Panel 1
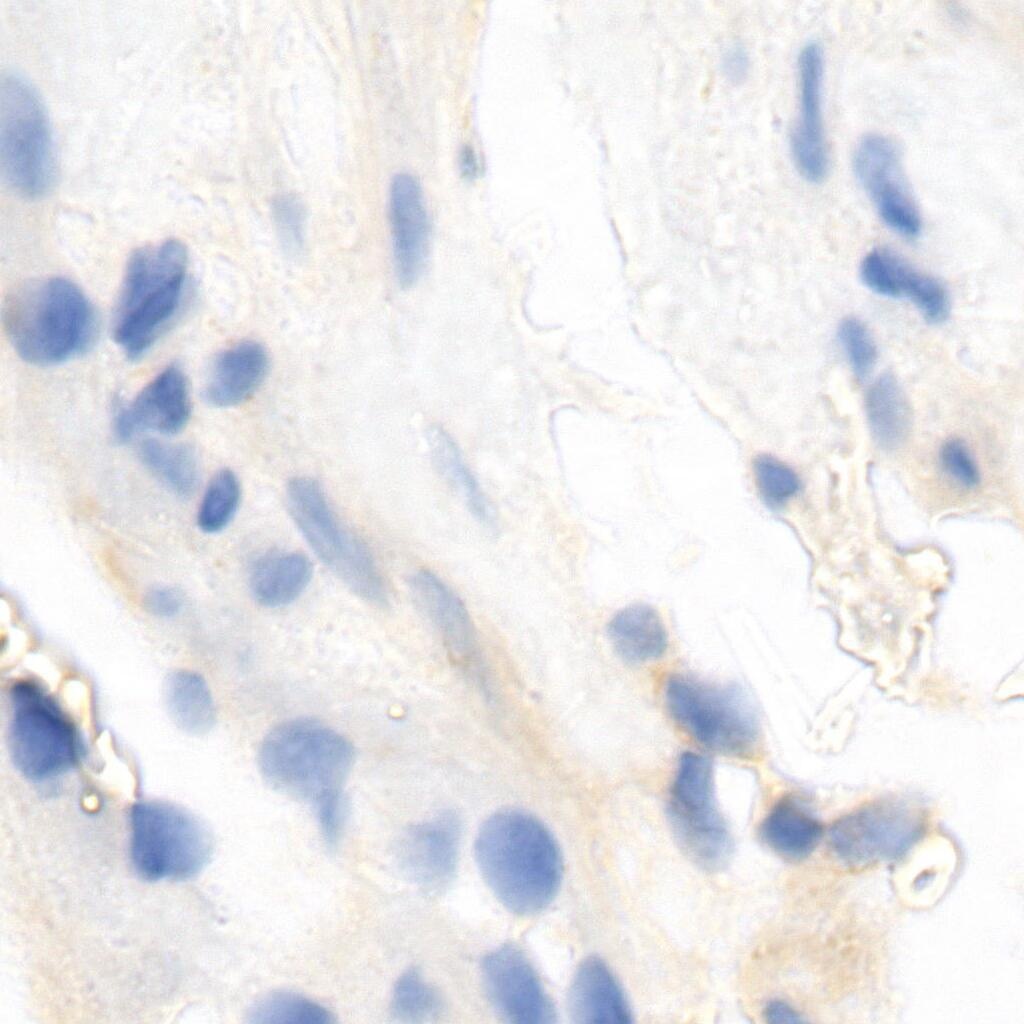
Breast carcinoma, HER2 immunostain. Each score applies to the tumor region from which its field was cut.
Region's HER2 IHC score: 0, negative.
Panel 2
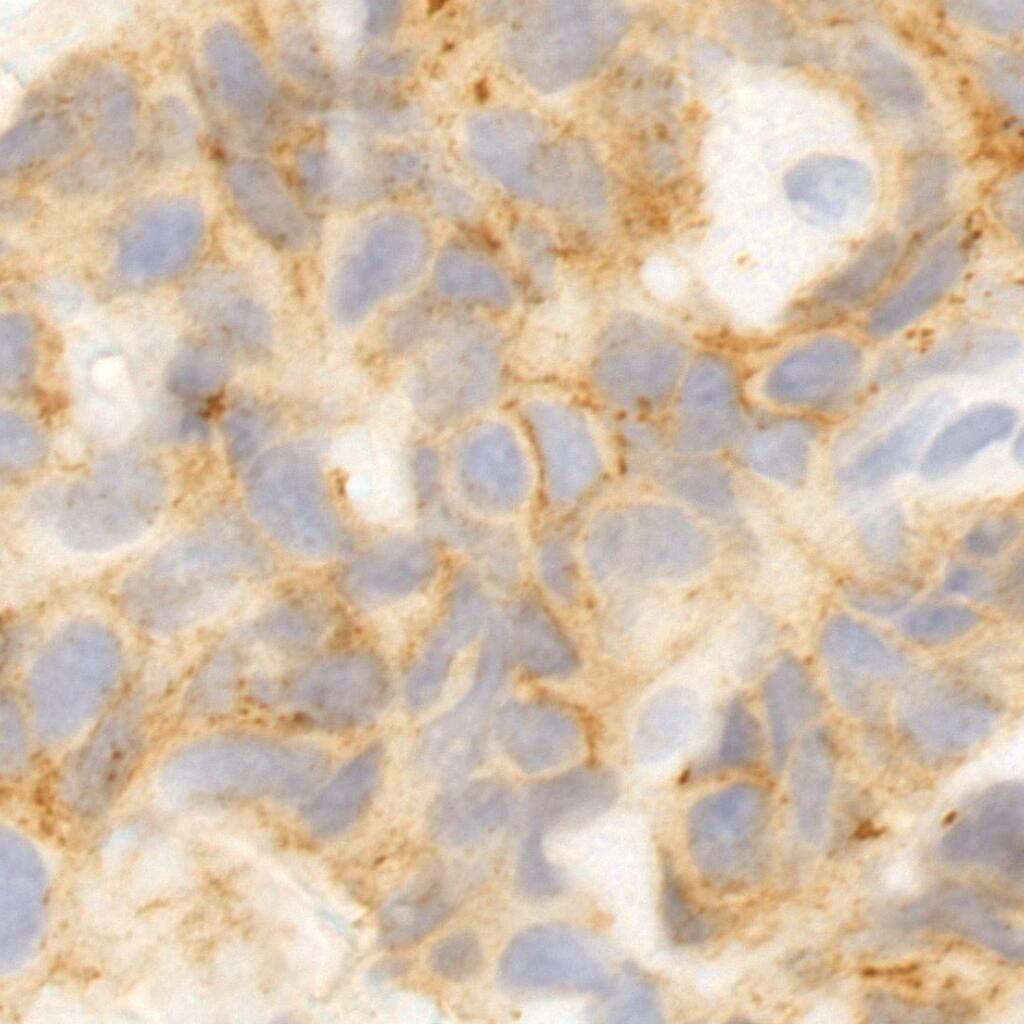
IHC score of the tumor region: 1+ (negative).
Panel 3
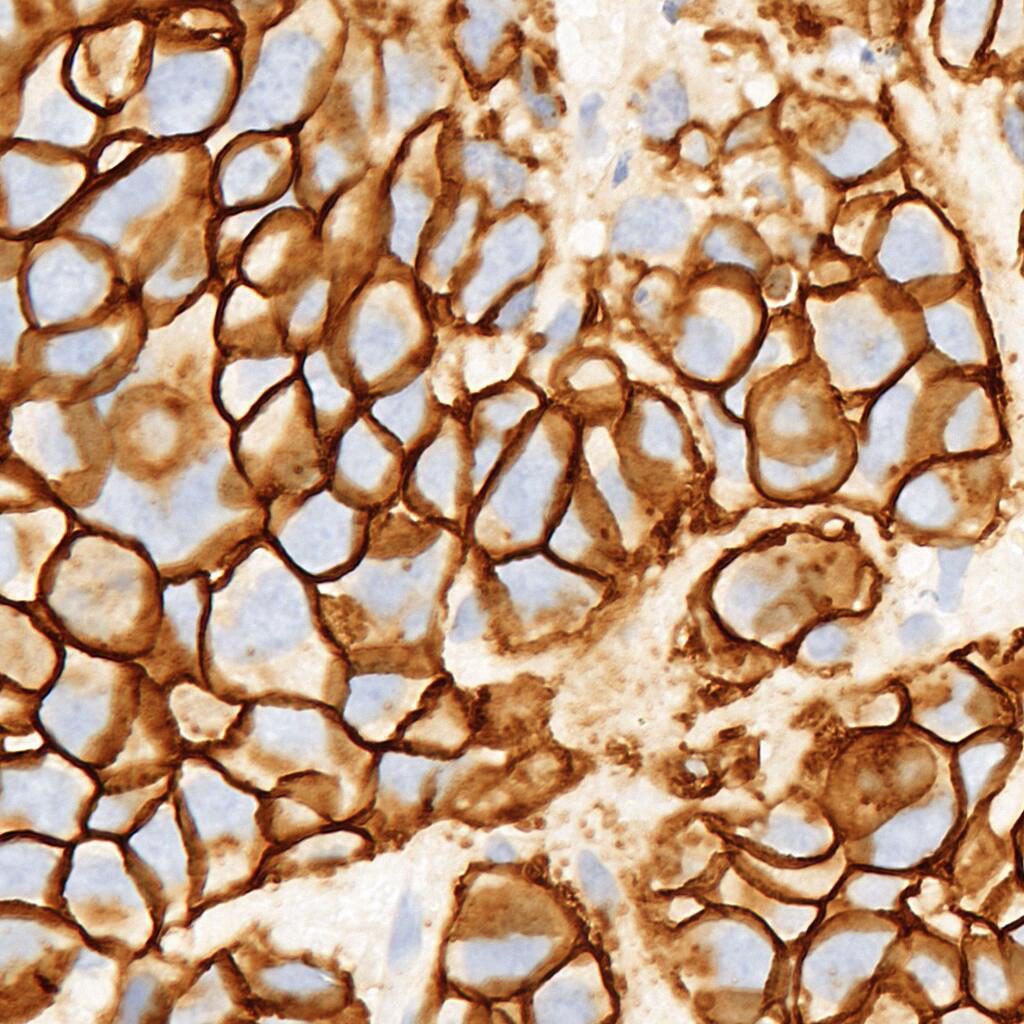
Region's HER2 IHC score: 3+, positive. This score means strong, complete circumferential membrane staining in more than 10% of tumor cells.
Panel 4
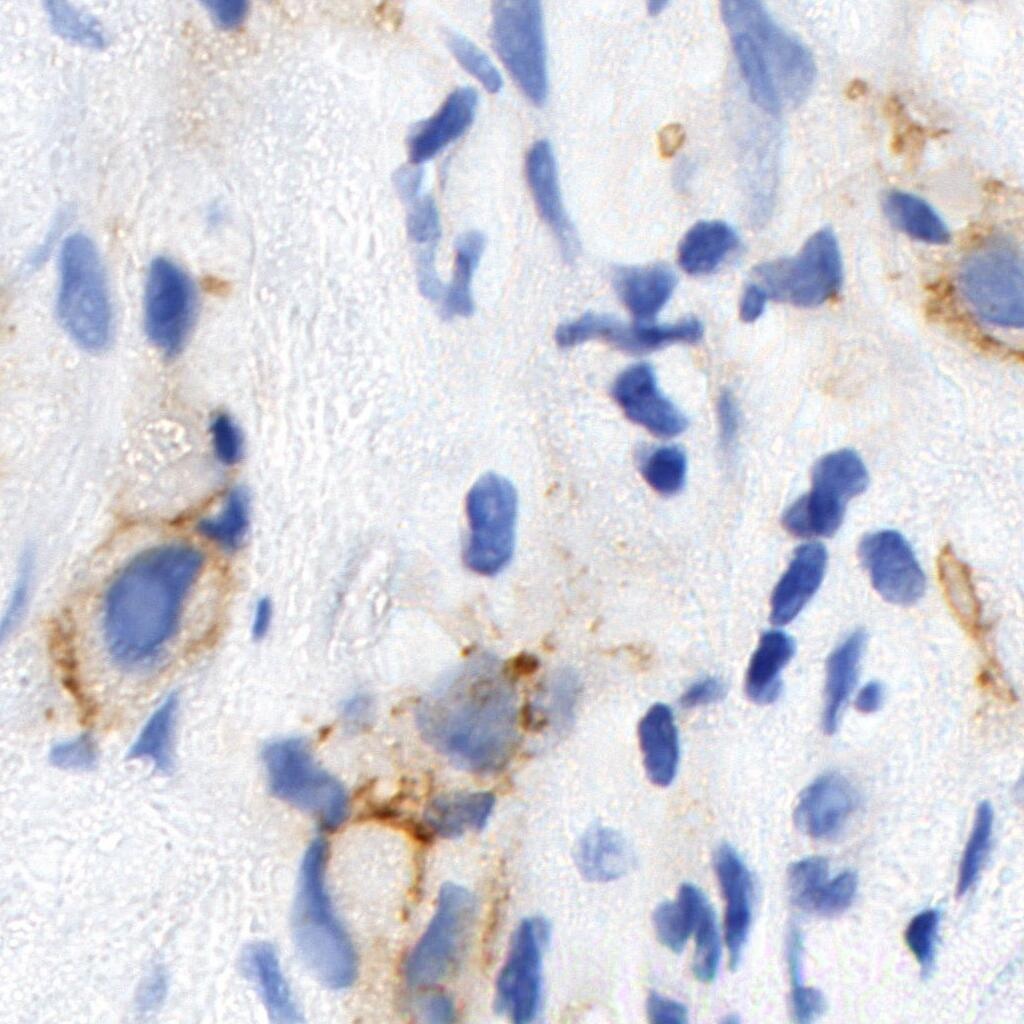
The region is equivocal for HER2 by immunohistochemistry (score 2+).